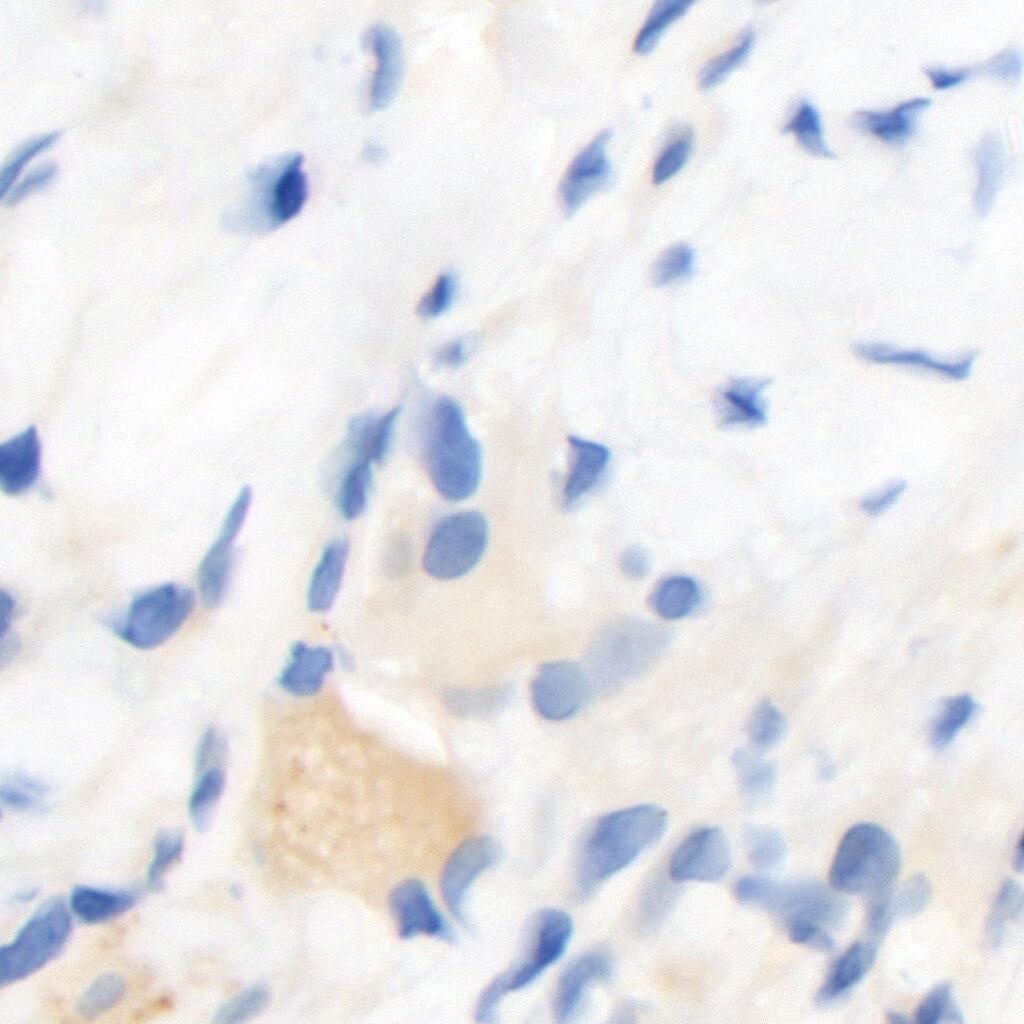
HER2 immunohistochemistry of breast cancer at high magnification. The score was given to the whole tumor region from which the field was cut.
The region scores 0, which is negative.